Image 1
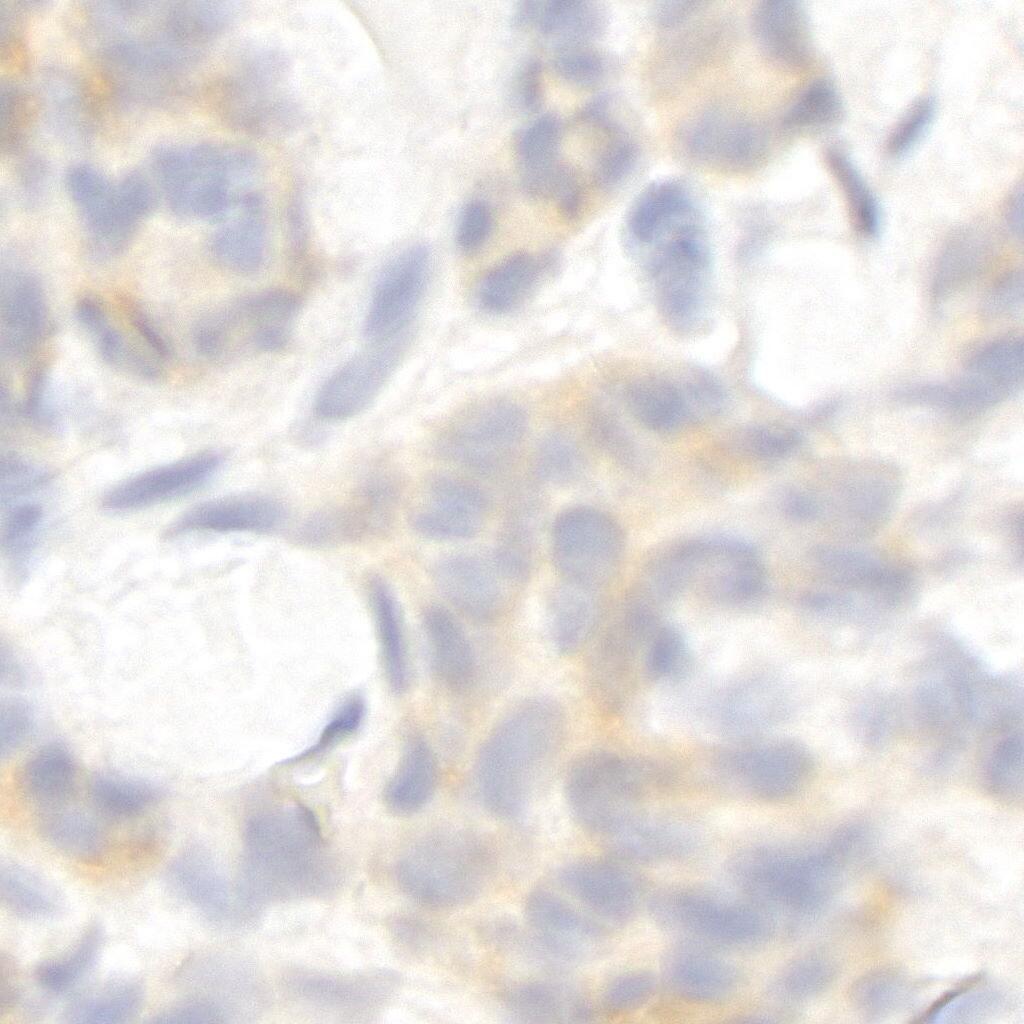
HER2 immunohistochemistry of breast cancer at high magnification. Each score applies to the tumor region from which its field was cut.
Region's HER2 IHC score: 0
Interpretation: negative
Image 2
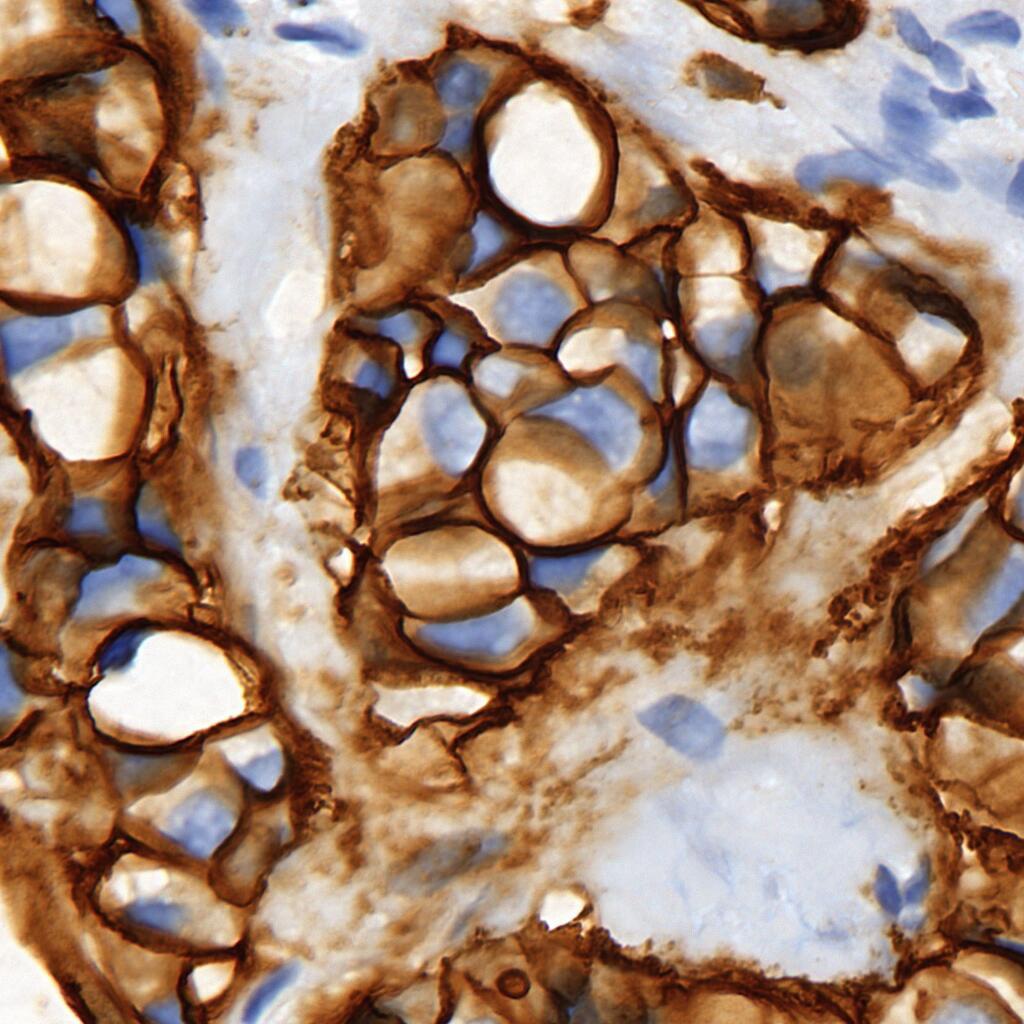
Region's HER2 IHC score: 3+
Interpretation: positive
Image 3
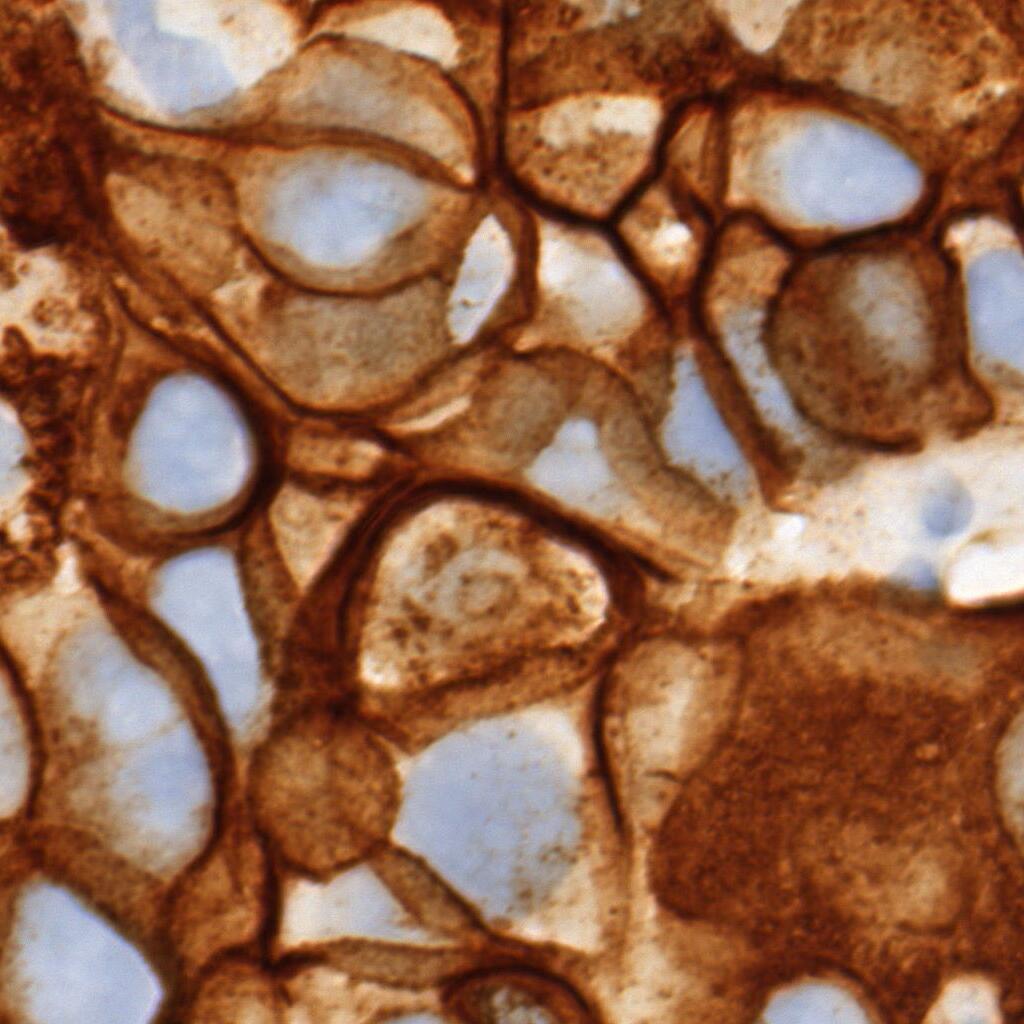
Region's HER2 IHC score: 3+
Interpretation: positive
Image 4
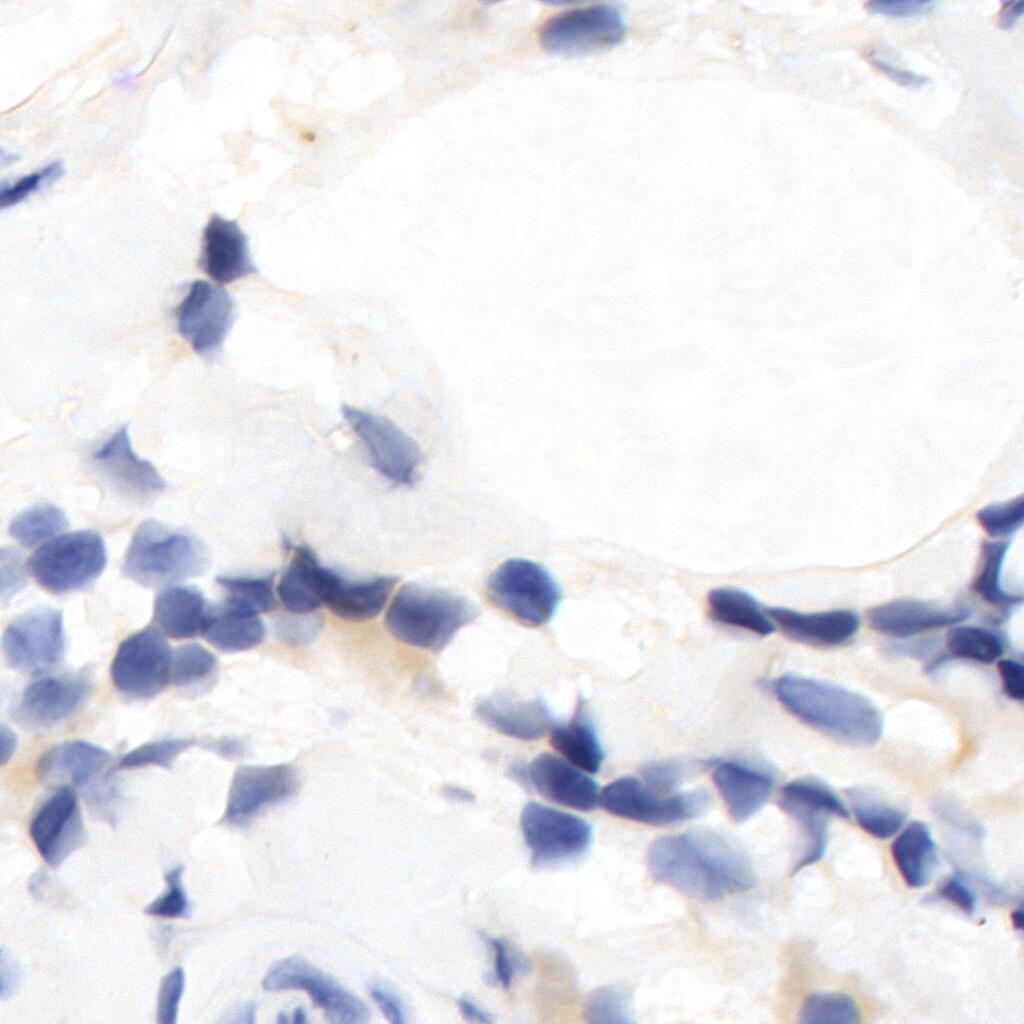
IHC score of the tumor region: 0
Interpretation: negative